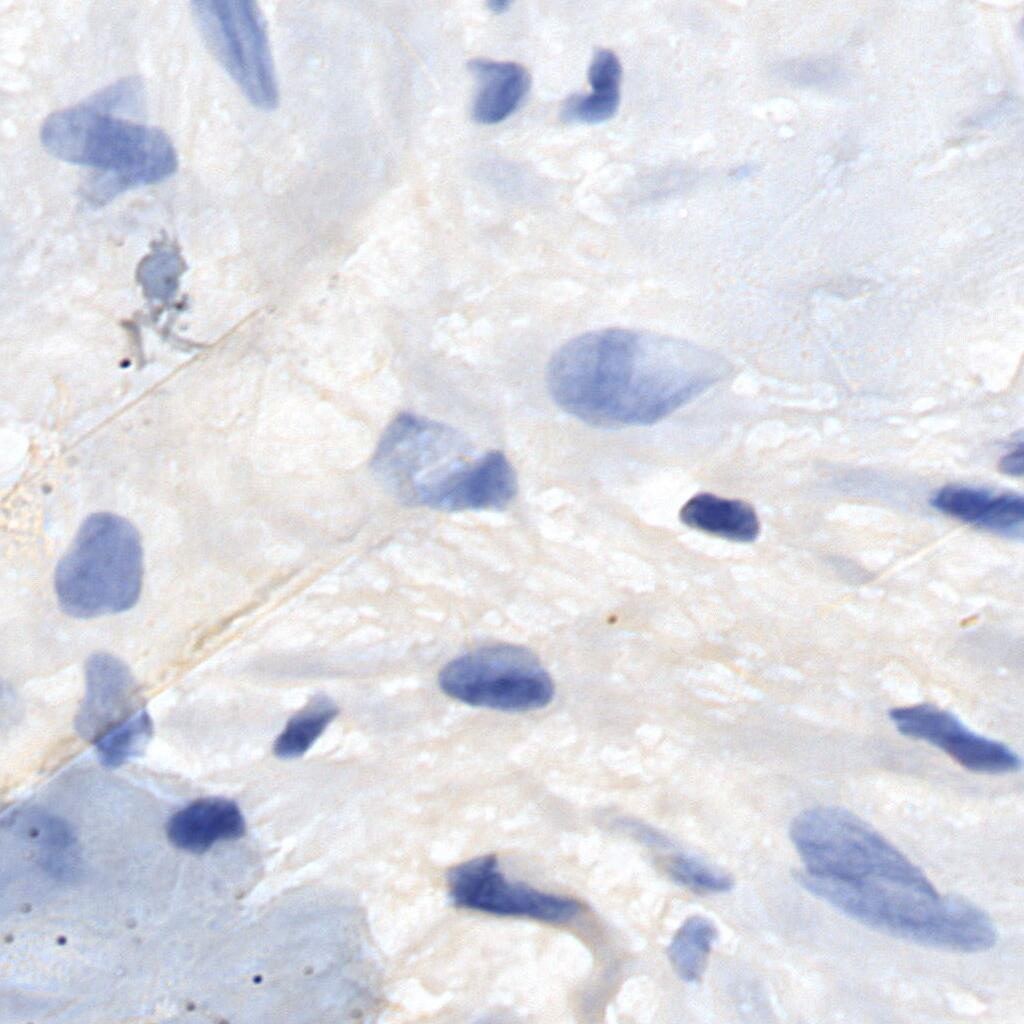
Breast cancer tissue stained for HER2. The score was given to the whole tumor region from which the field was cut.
Region's HER2 IHC score: 0
Interpretation: negative